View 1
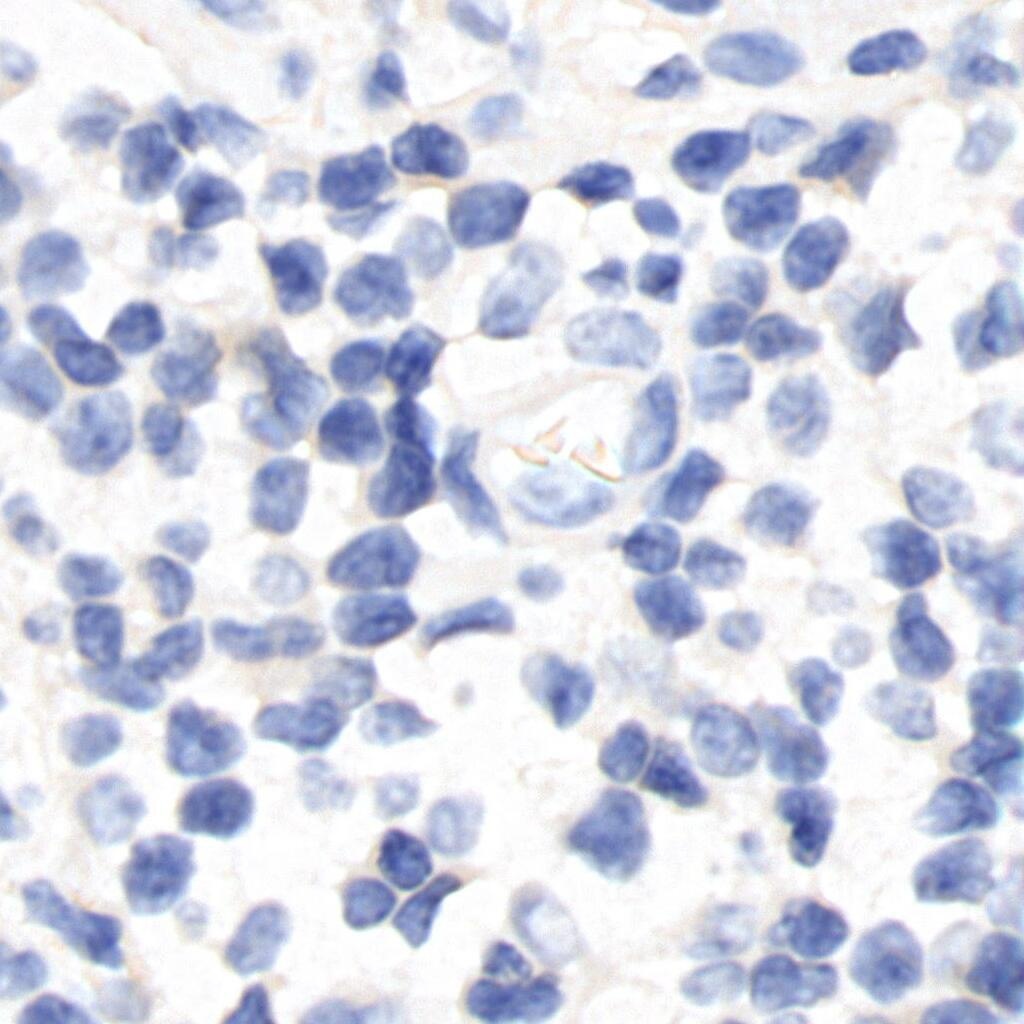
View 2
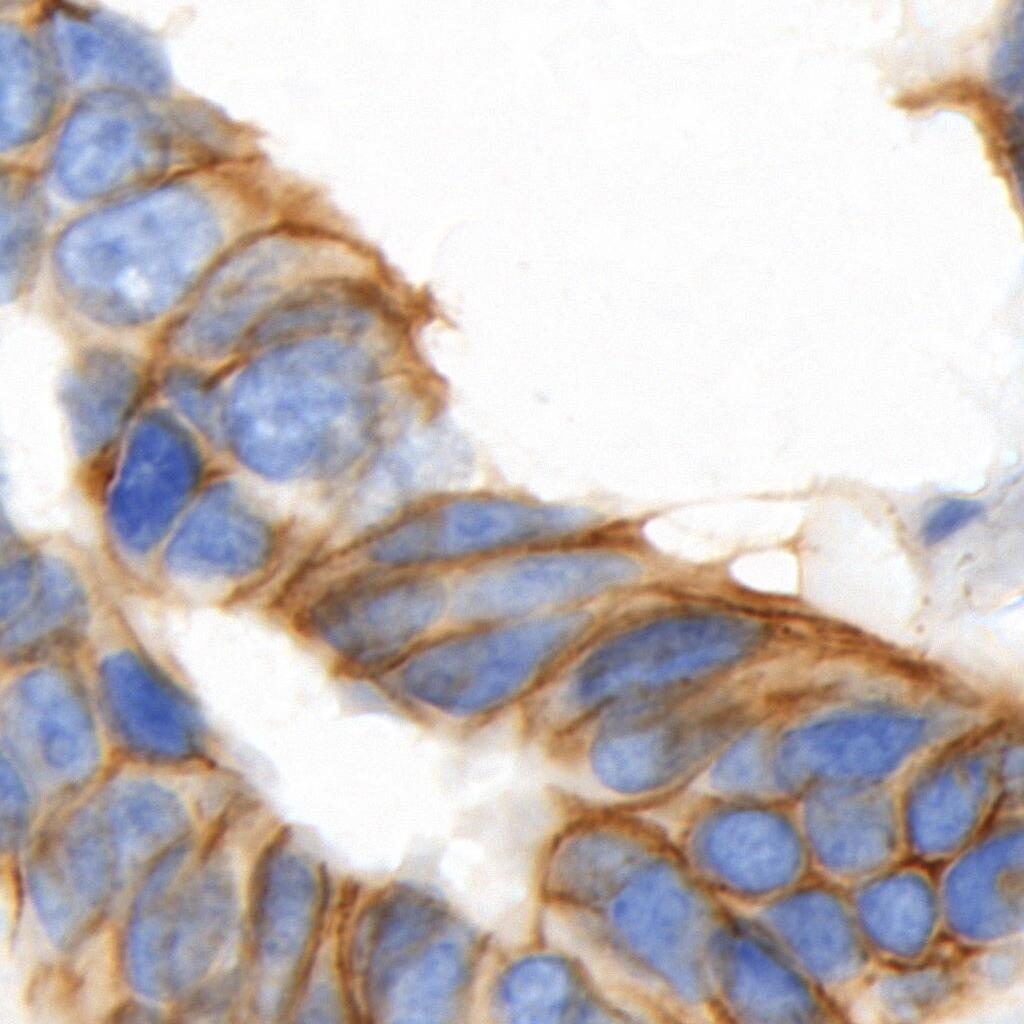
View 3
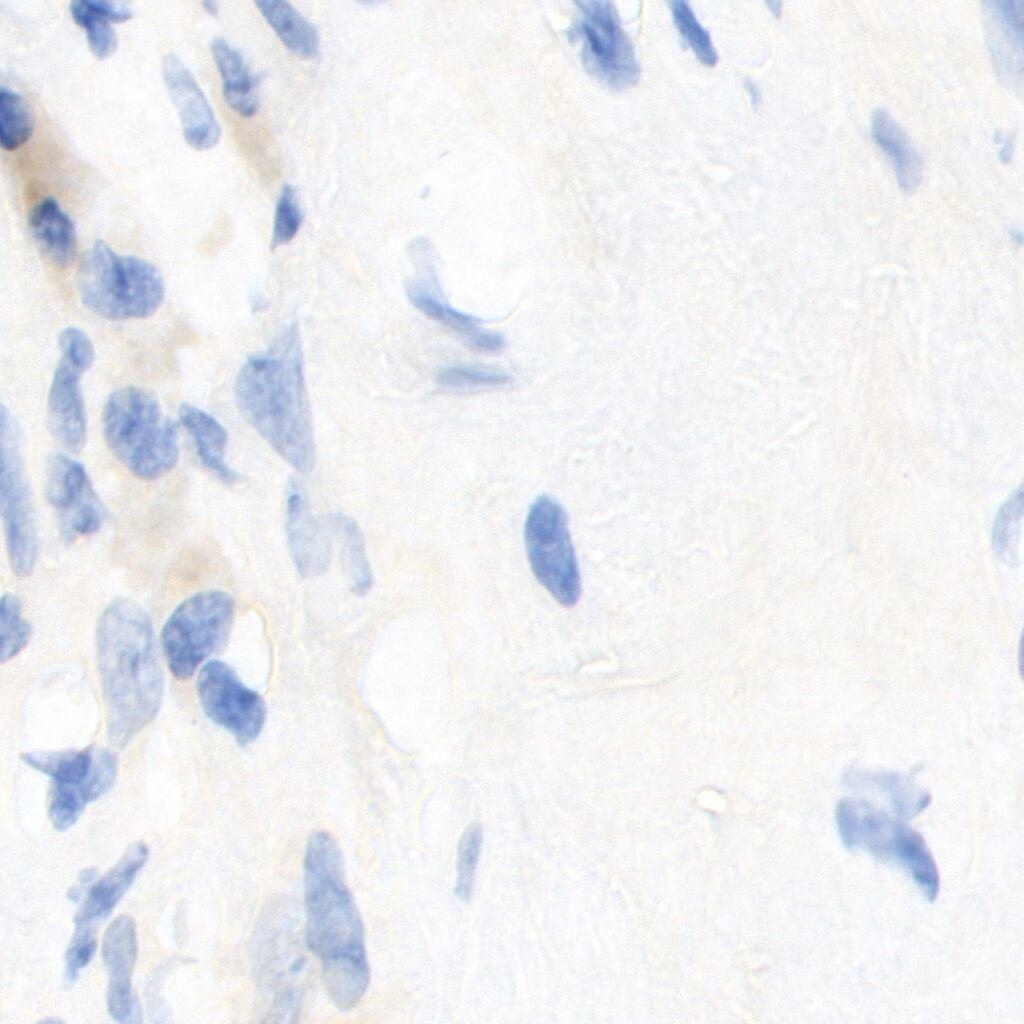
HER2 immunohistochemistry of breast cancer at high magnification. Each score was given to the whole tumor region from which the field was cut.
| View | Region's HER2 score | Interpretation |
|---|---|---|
| 1 | 0 | negative |
| 2 | 2+ | equivocal |
| 3 | 0 | negative |